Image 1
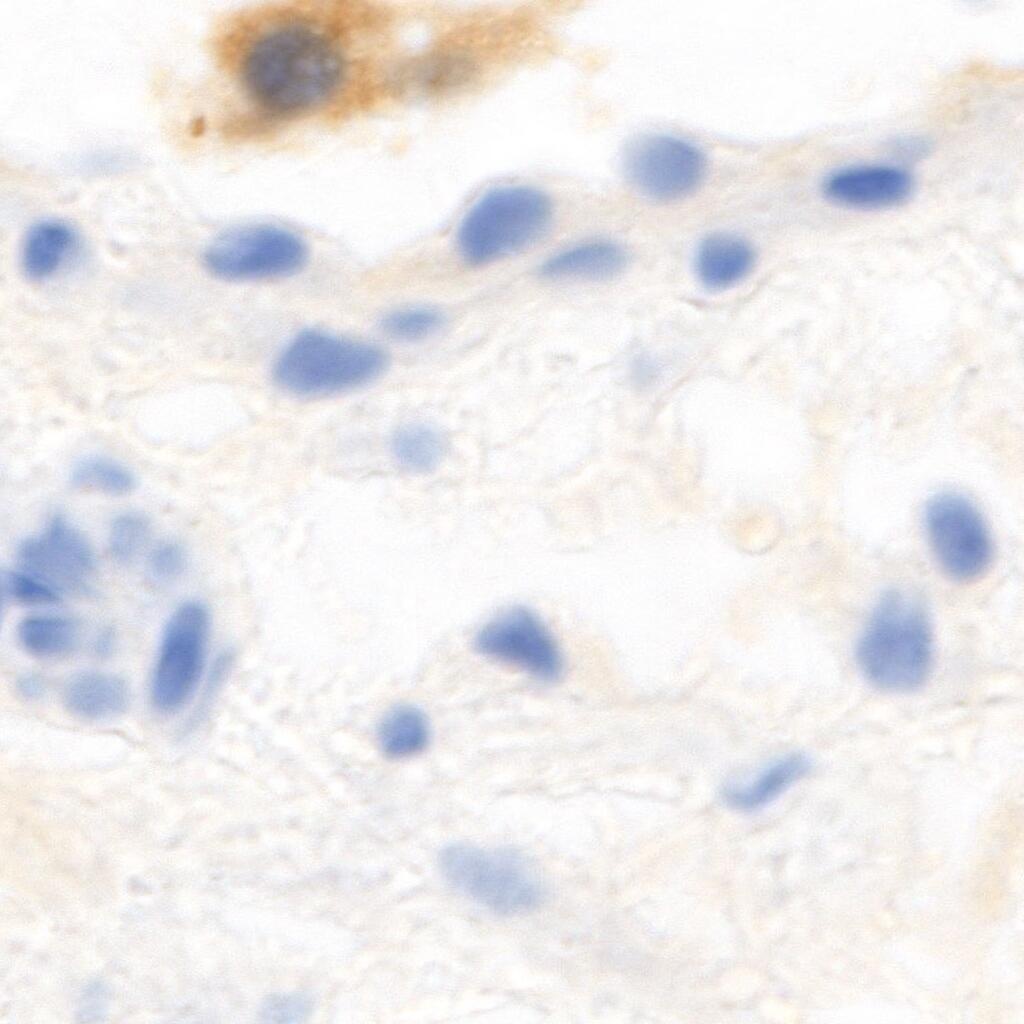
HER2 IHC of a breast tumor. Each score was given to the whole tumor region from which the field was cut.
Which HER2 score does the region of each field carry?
The region scores 0, which is negative.
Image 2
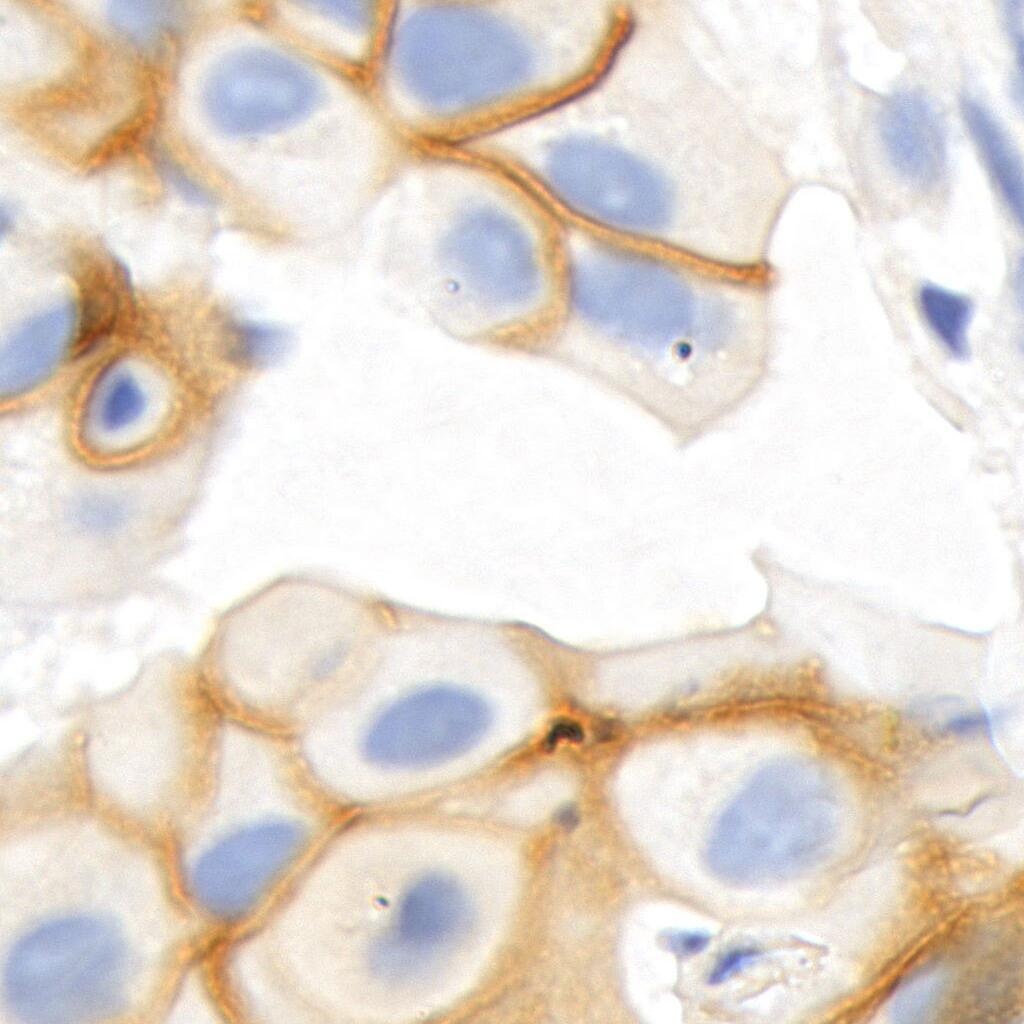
HER2 score of the region: 2+, equivocal. This score means weak to moderate circumferential membrane staining in over 10% of tumor cells.
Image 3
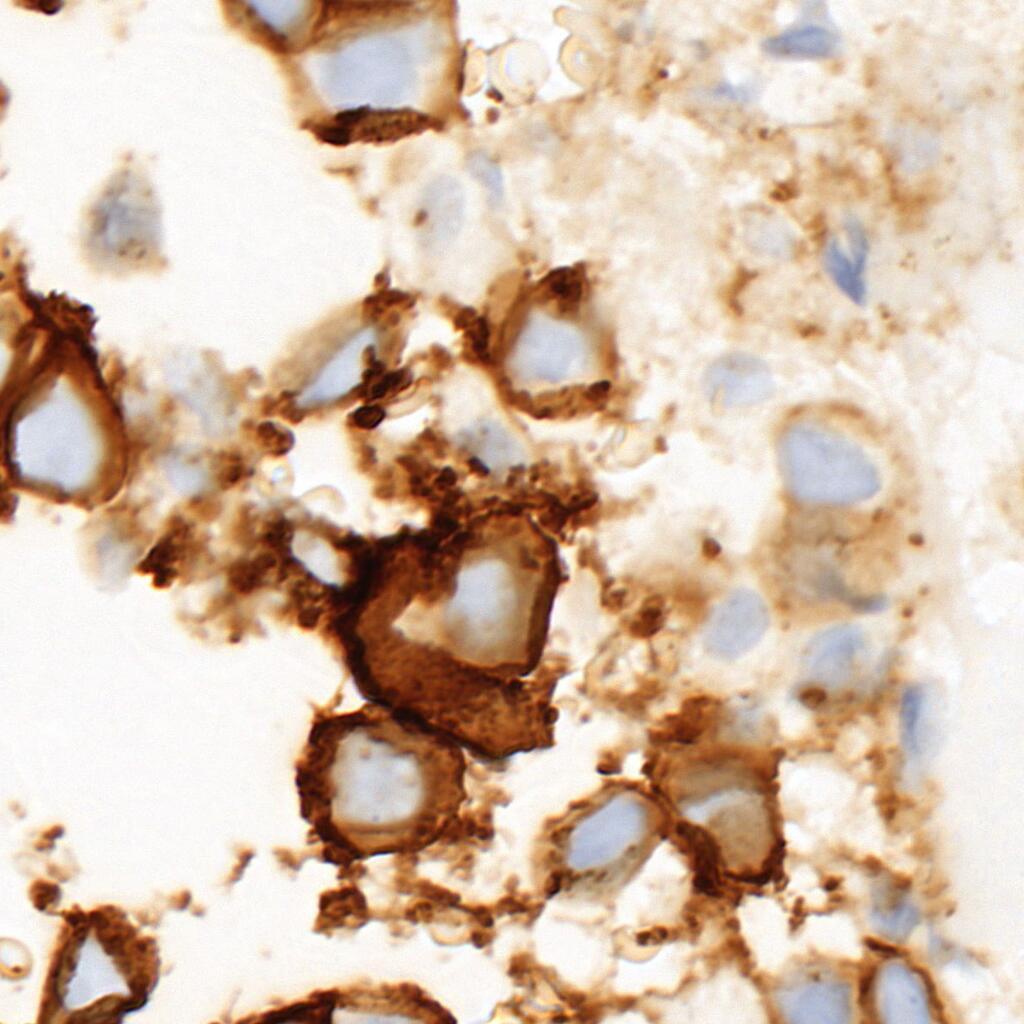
IHC score of the tumor region: 3+, positive. This score means intense, complete circumferential membrane staining in over 10% of tumor cells.